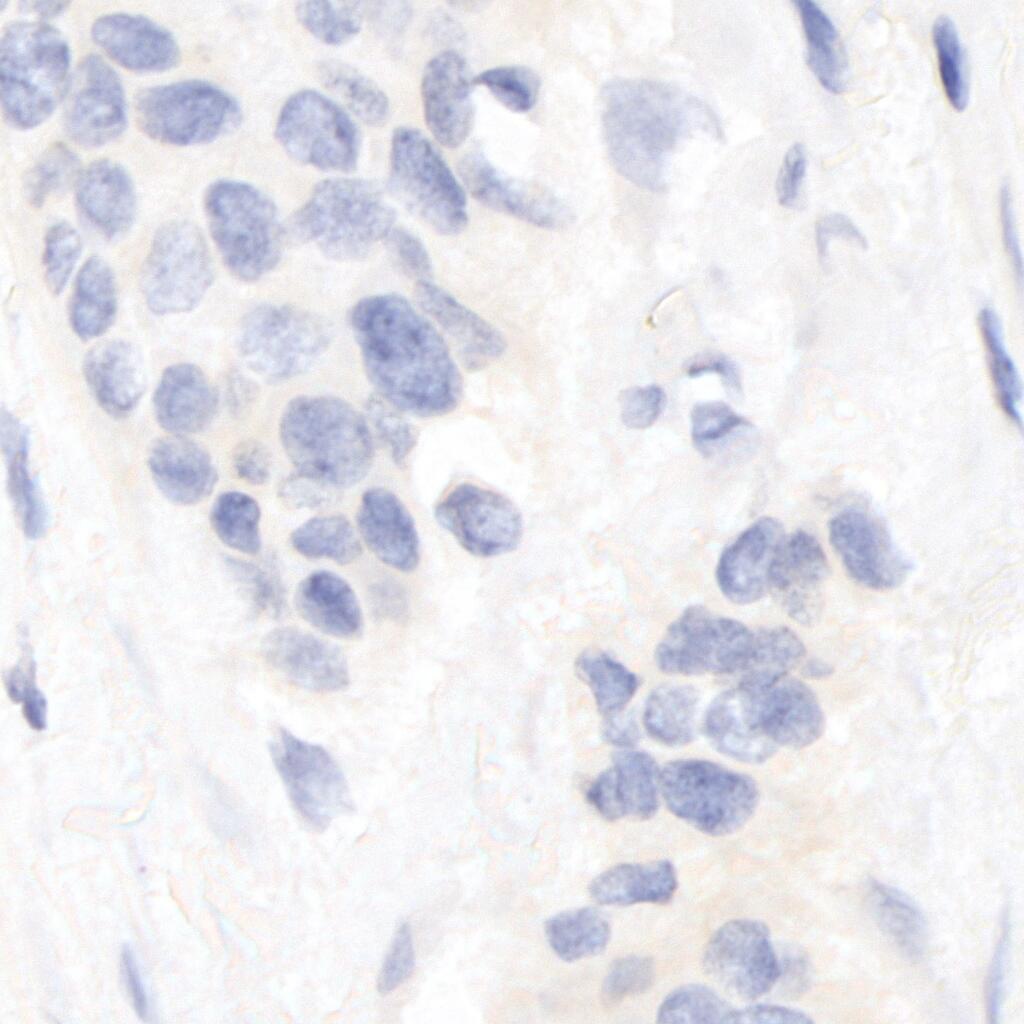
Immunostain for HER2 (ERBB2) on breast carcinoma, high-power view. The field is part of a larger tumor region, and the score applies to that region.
Region's HER2 IHC score: 0 (negative).